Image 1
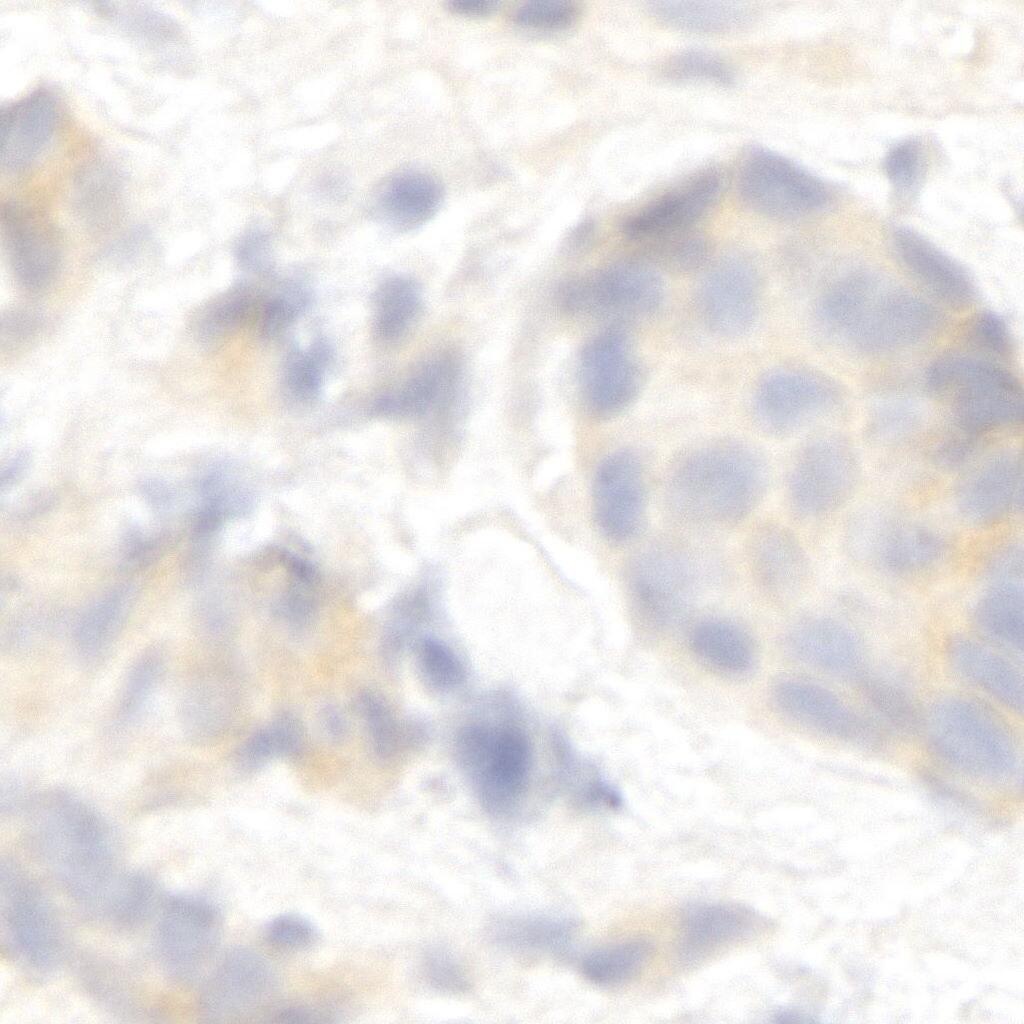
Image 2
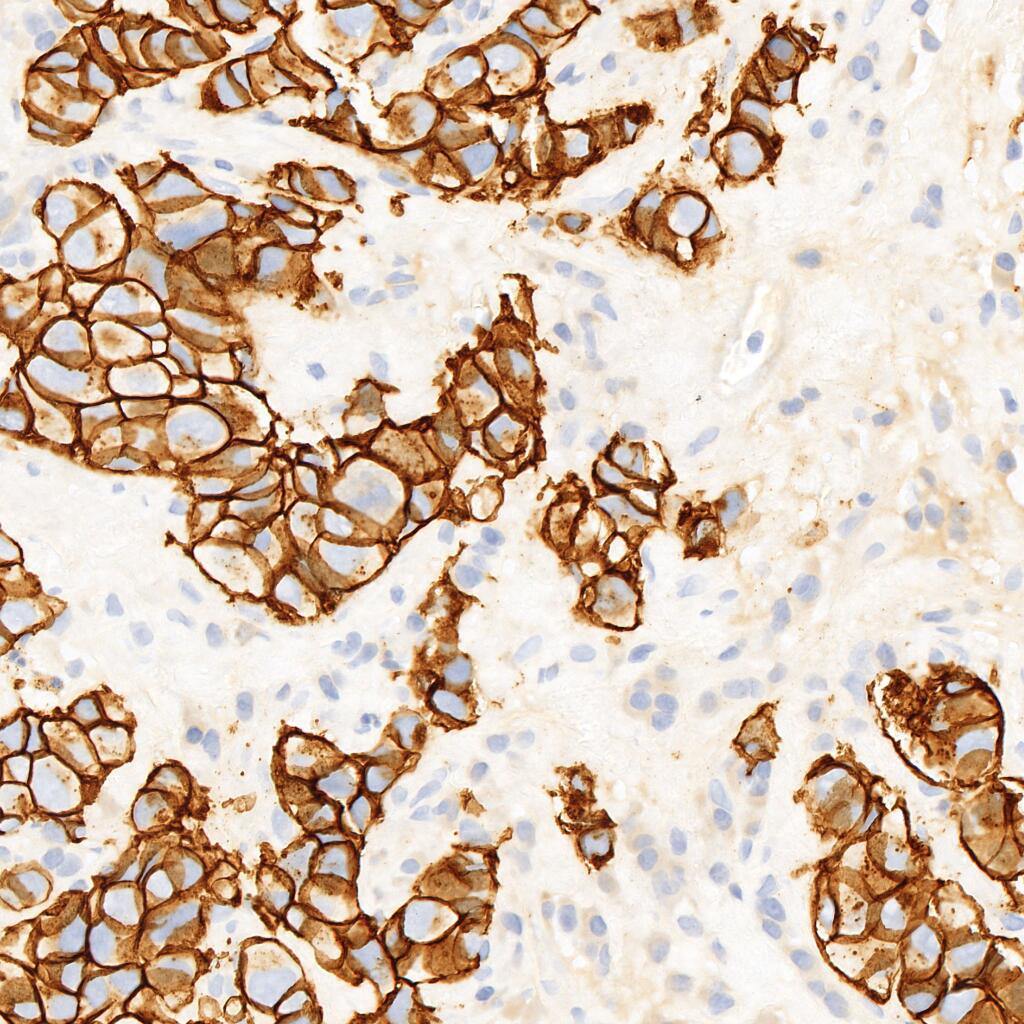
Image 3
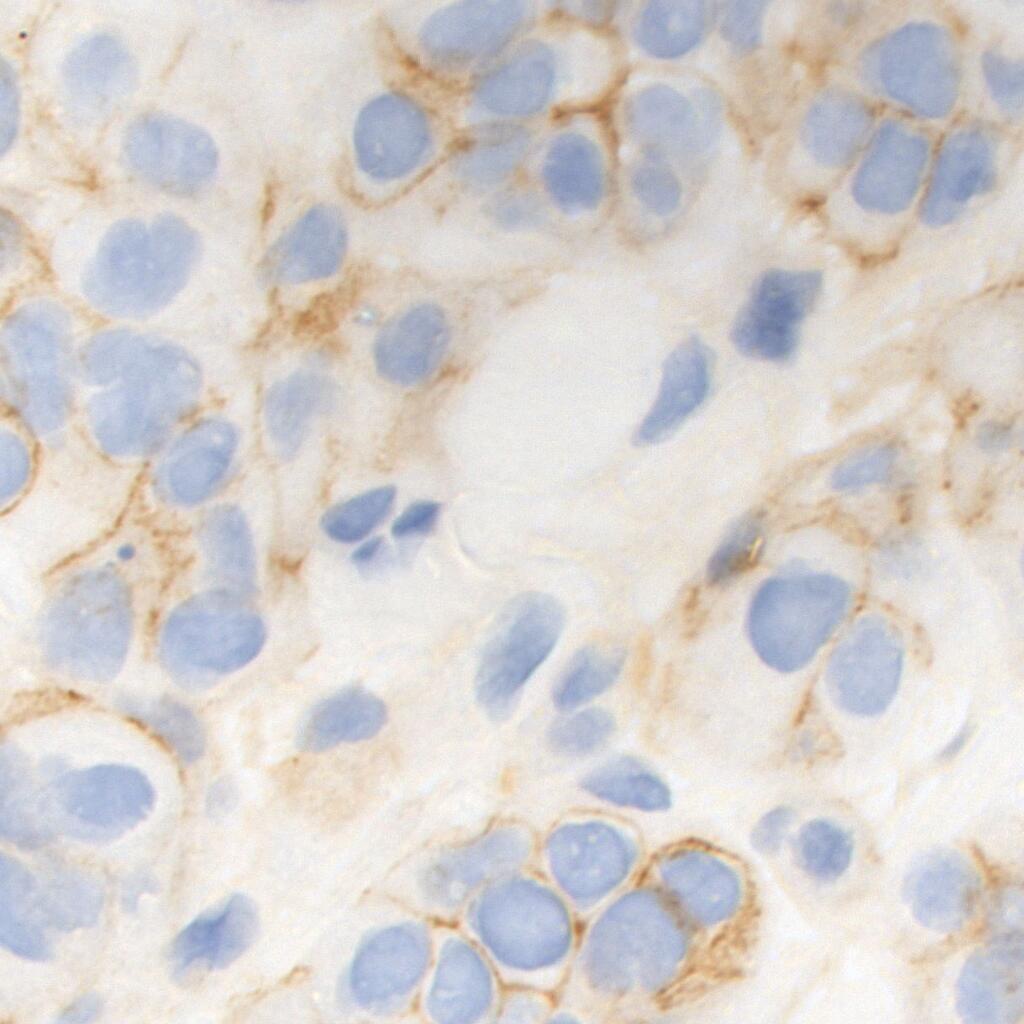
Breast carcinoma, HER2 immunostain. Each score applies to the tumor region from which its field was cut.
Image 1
Region's HER2 IHC score: 0
Interpretation: negative
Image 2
IHC score of the tumor region: 3+
Interpretation: positive
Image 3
HER2 score of the region: 1+
Interpretation: negative